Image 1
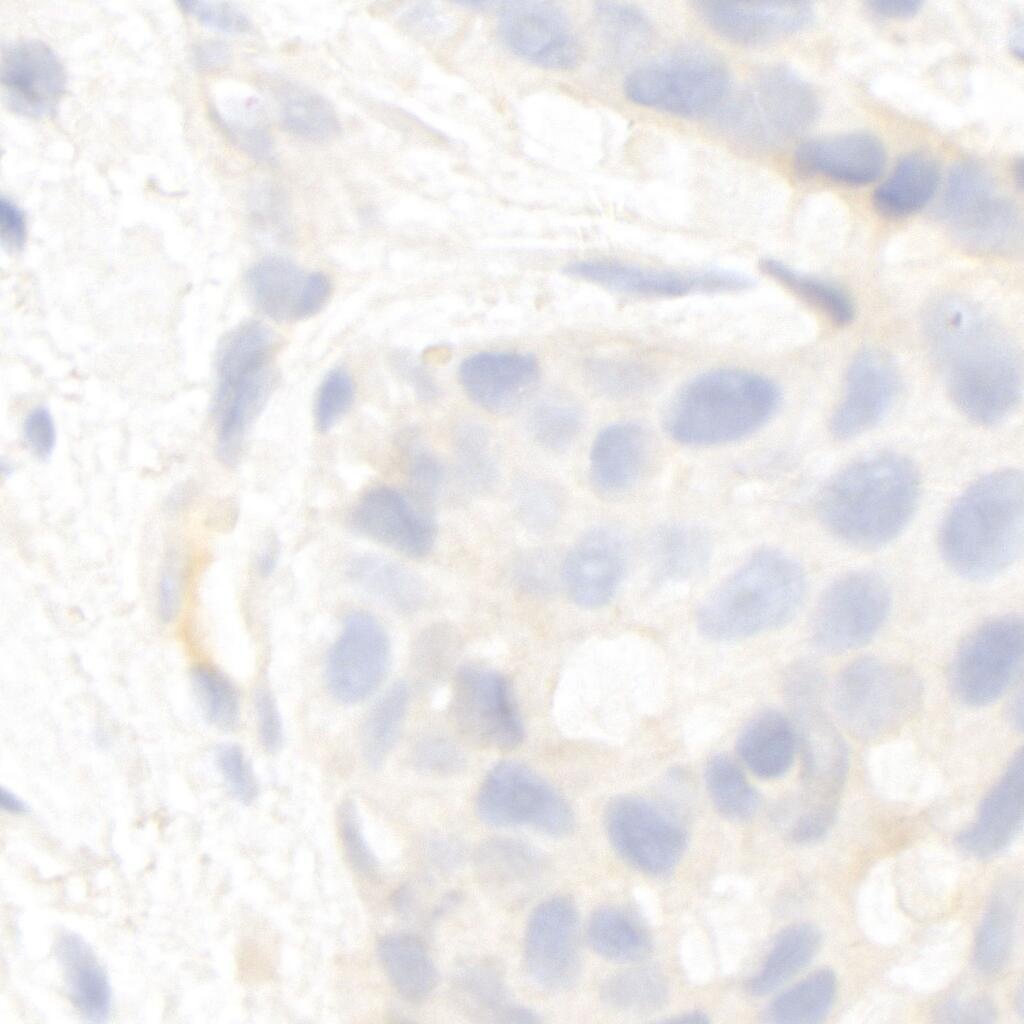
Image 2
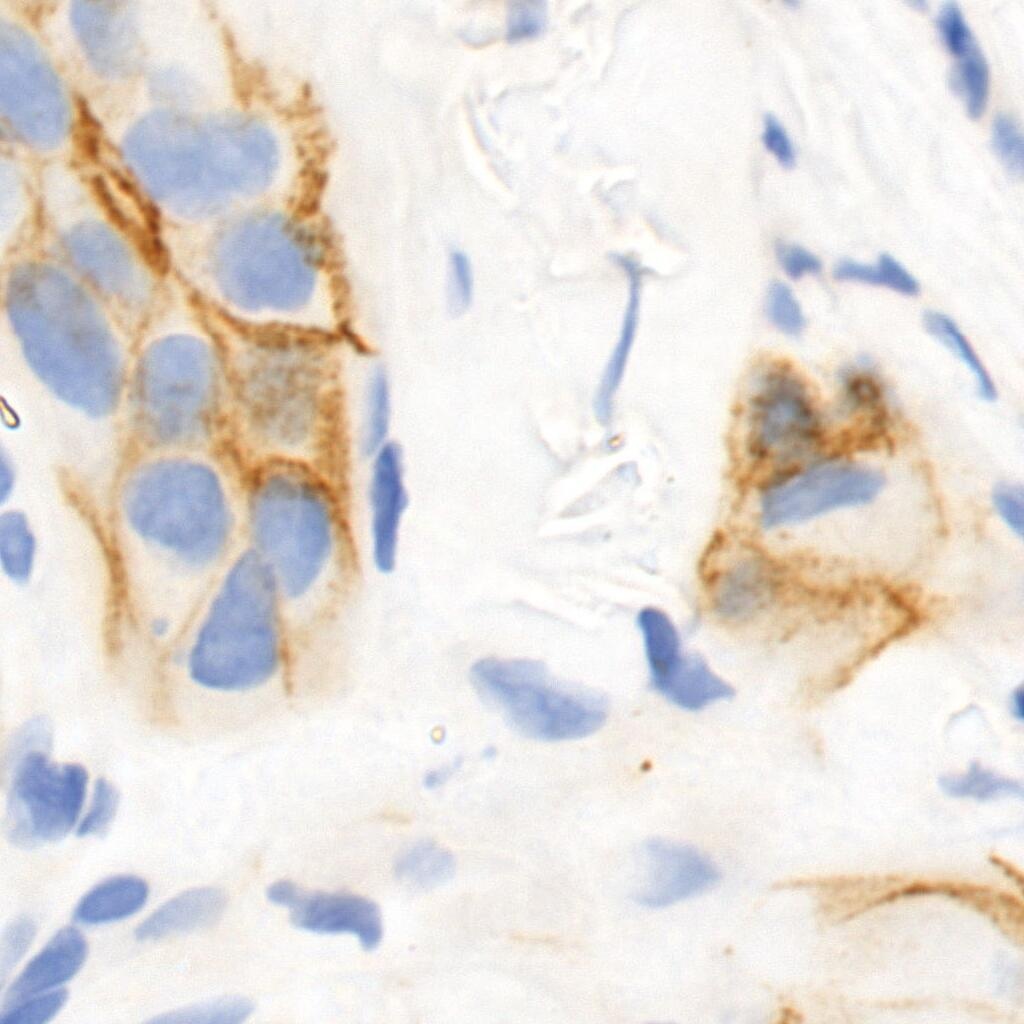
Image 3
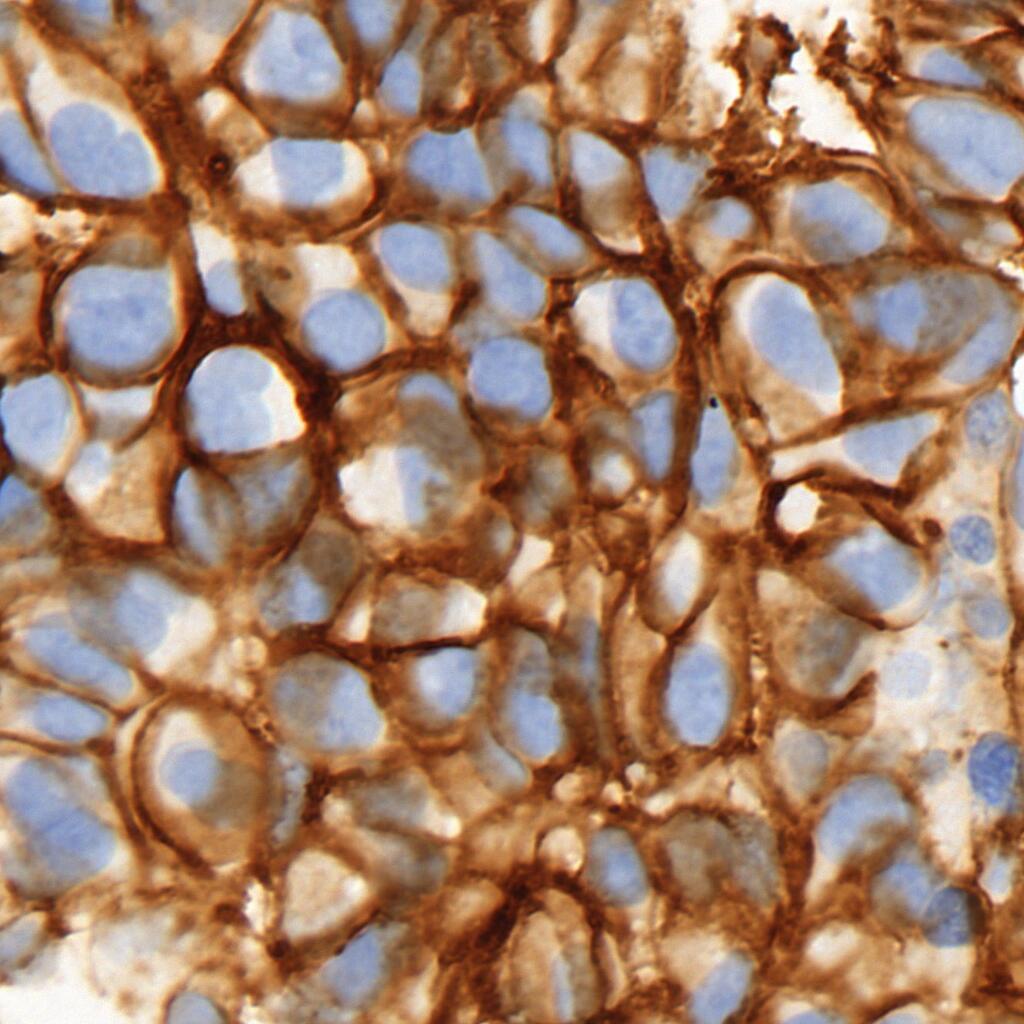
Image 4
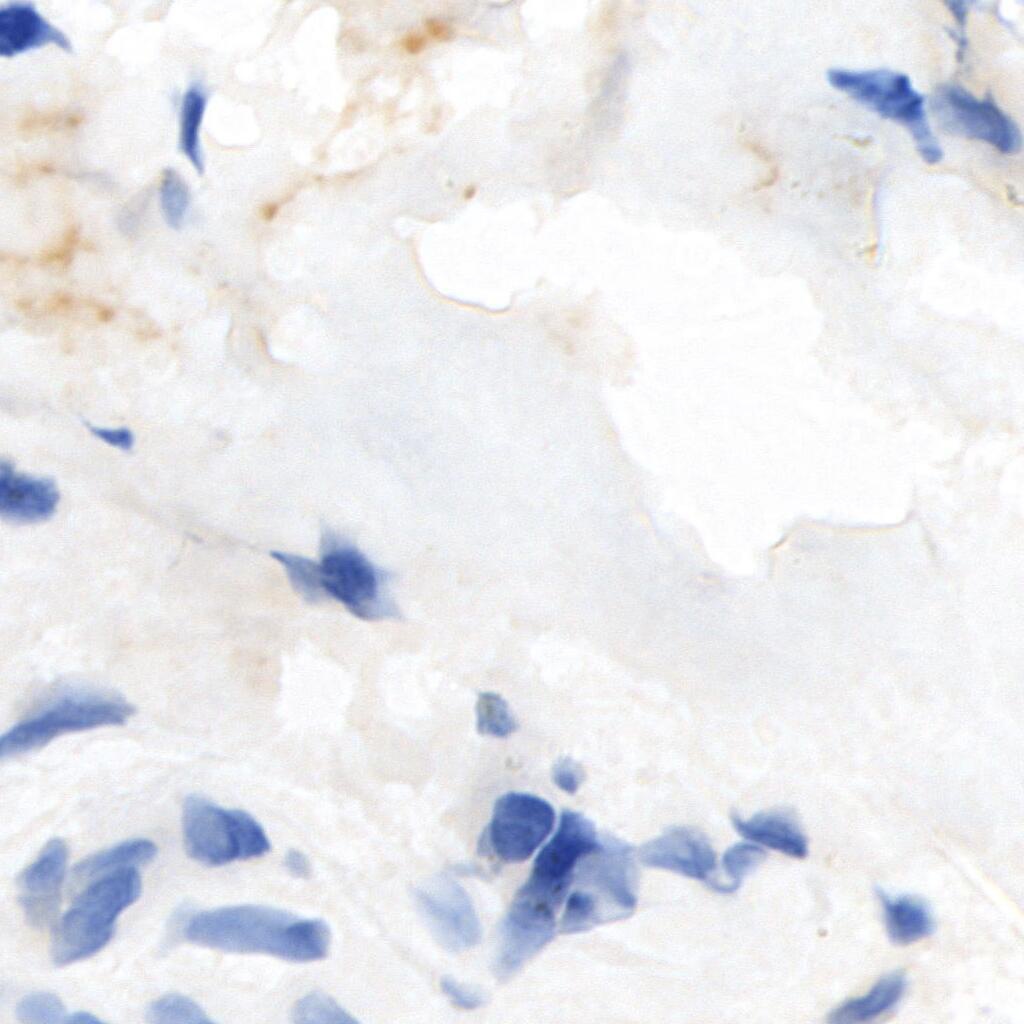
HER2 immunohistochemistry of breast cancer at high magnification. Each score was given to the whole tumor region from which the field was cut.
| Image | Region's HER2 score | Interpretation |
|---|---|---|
| 1 | 0 | negative |
| 2 | 2+ | equivocal |
| 3 | 3+ | positive |
| 4 | 0 | negative |